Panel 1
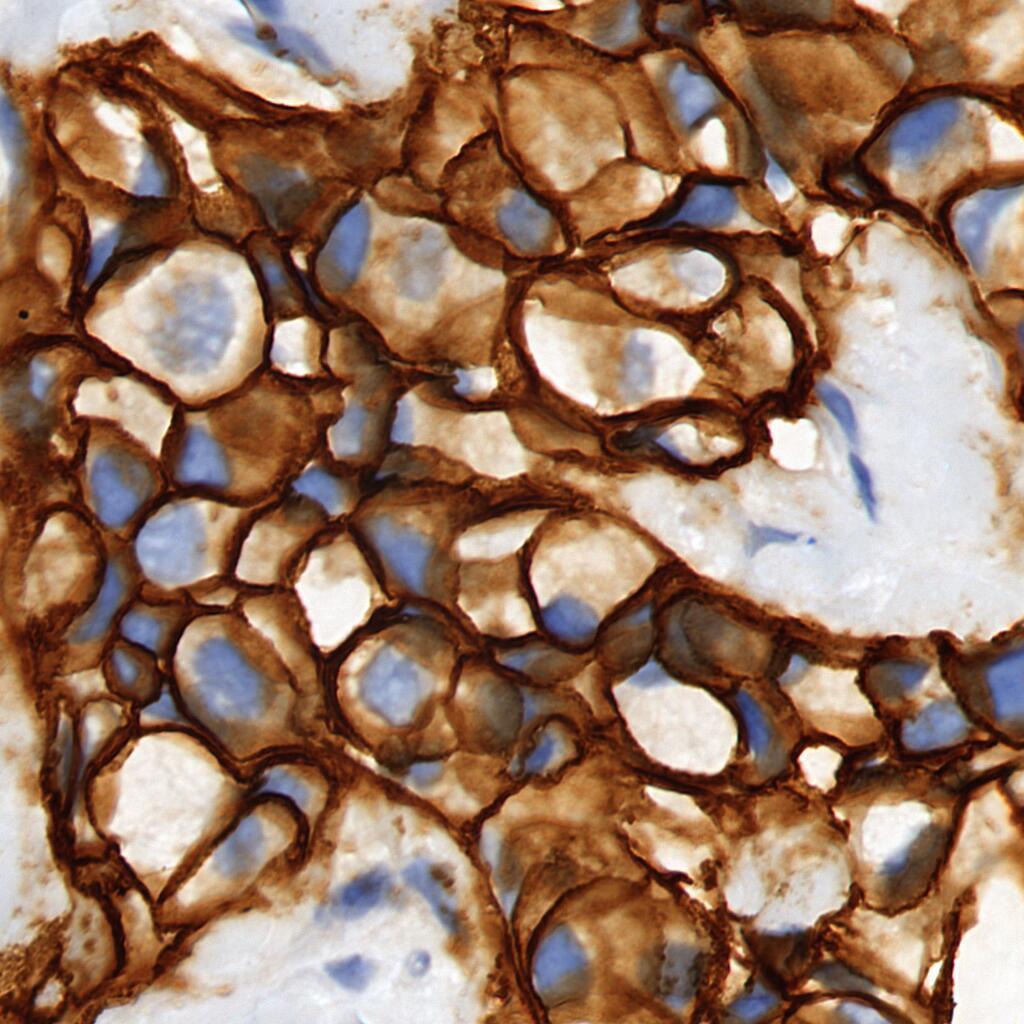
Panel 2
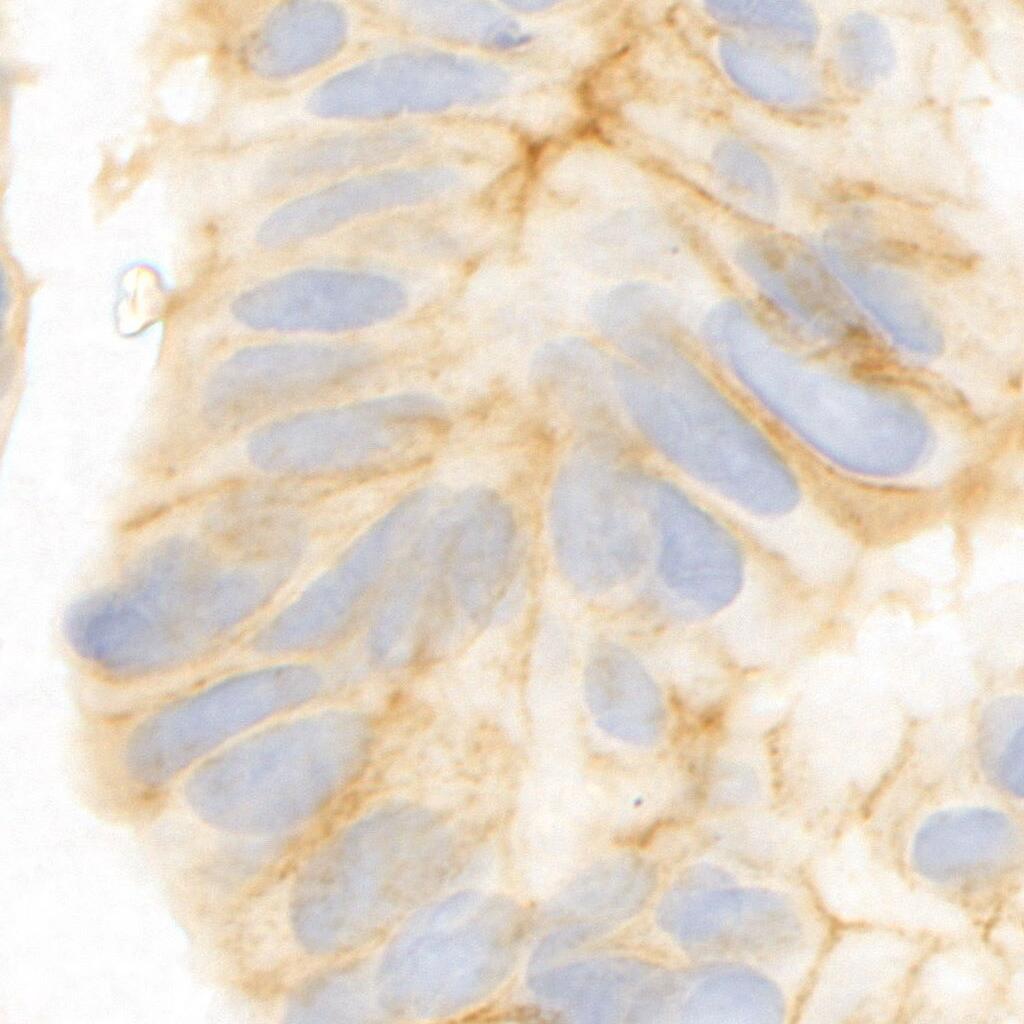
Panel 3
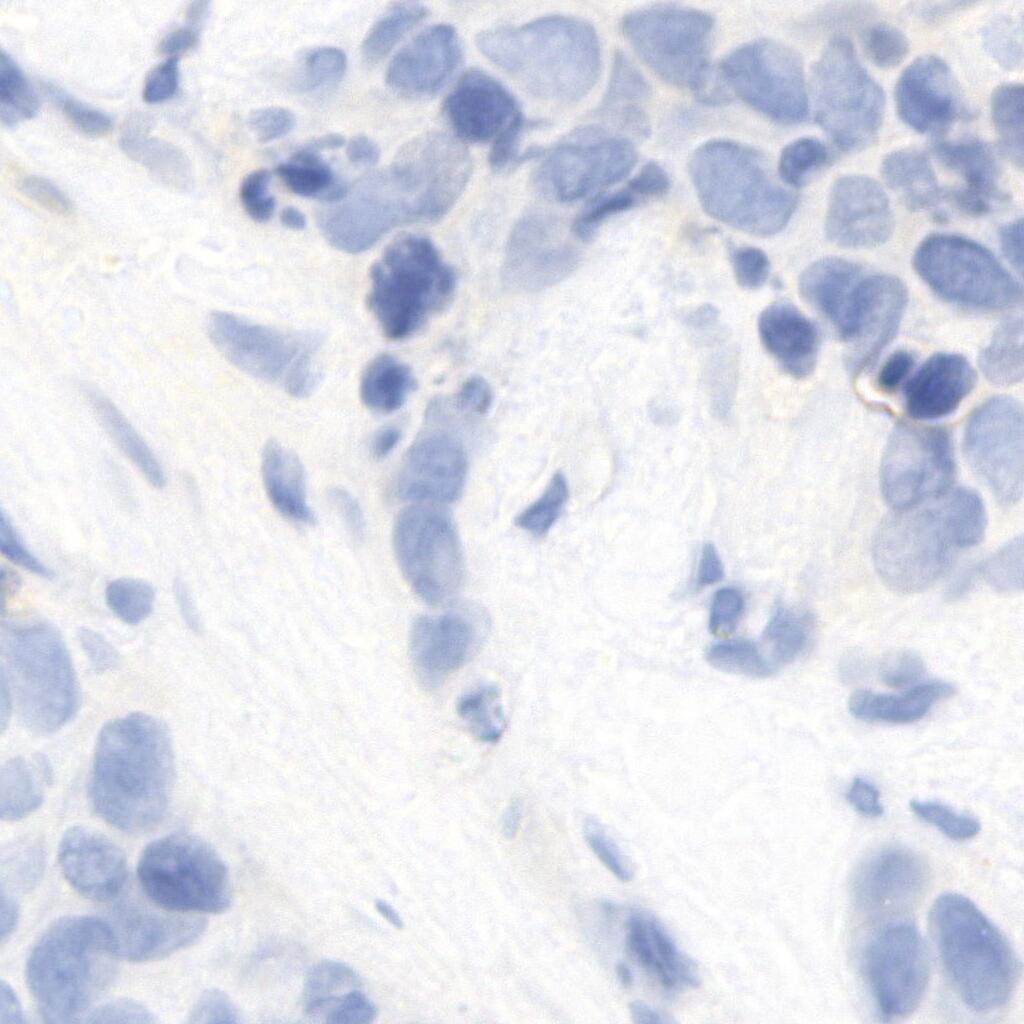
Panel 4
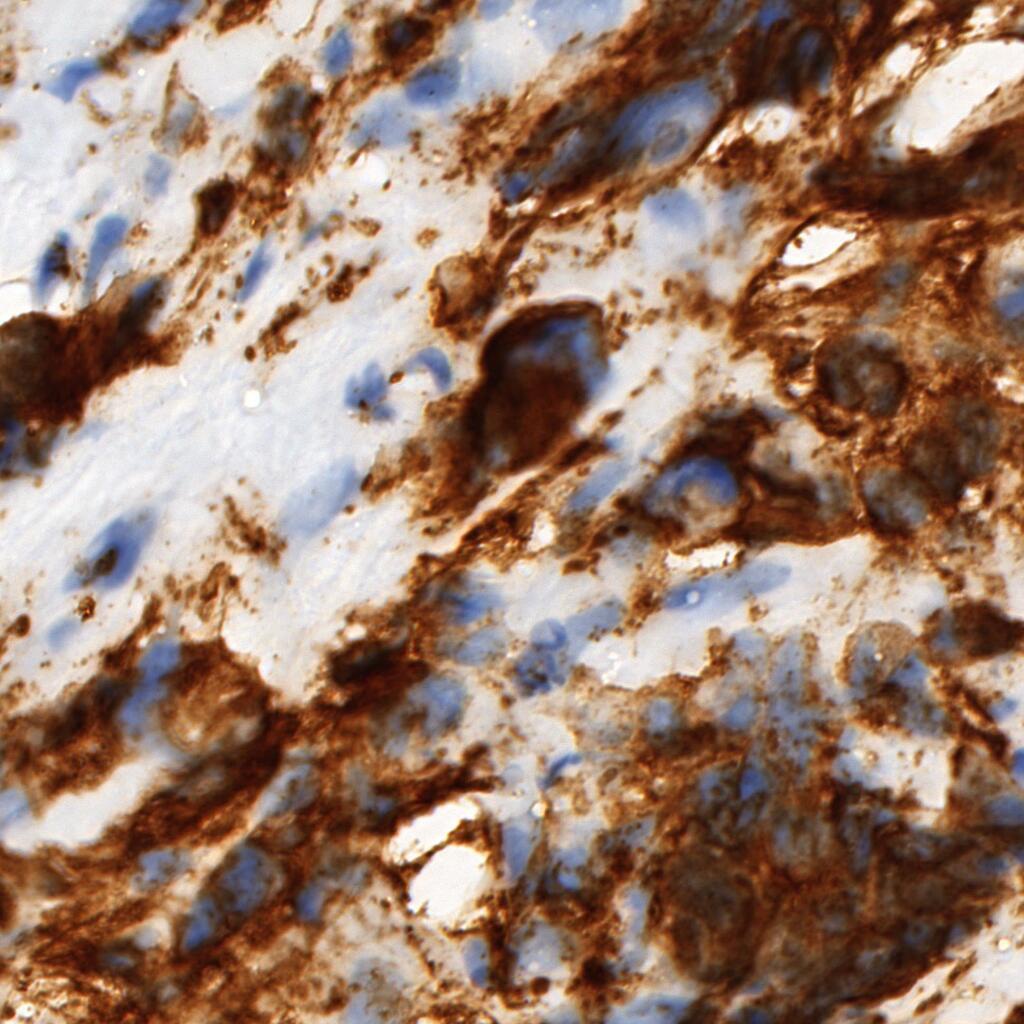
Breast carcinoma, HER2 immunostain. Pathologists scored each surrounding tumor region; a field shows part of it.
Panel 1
{"region_her2_ihc_score": "3+", "interpretation": "positive"}
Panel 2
{"region_her2_ihc_score": "1+", "interpretation": "negative"}
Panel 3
{"region_her2_ihc_score": "0", "interpretation": "negative"}
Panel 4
{"region_her2_score": "3+", "interpretation": "positive"}